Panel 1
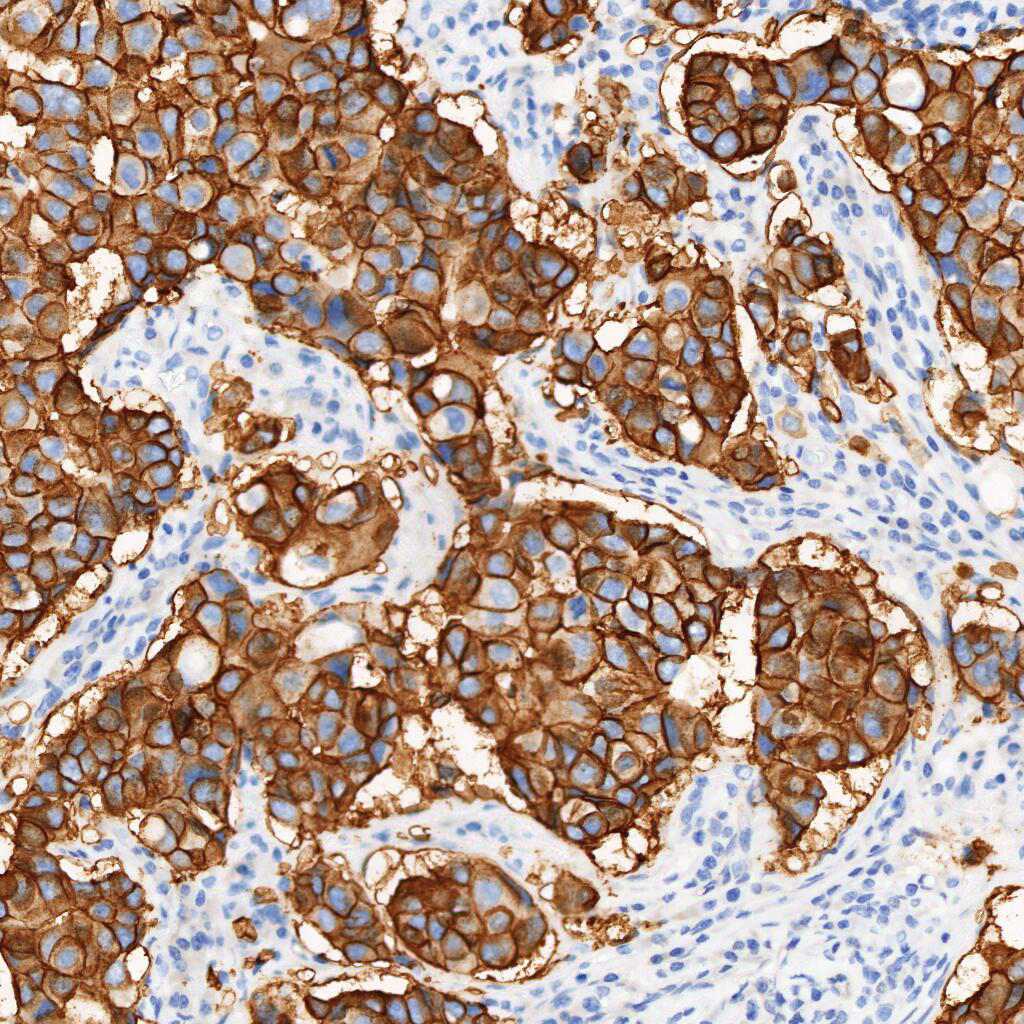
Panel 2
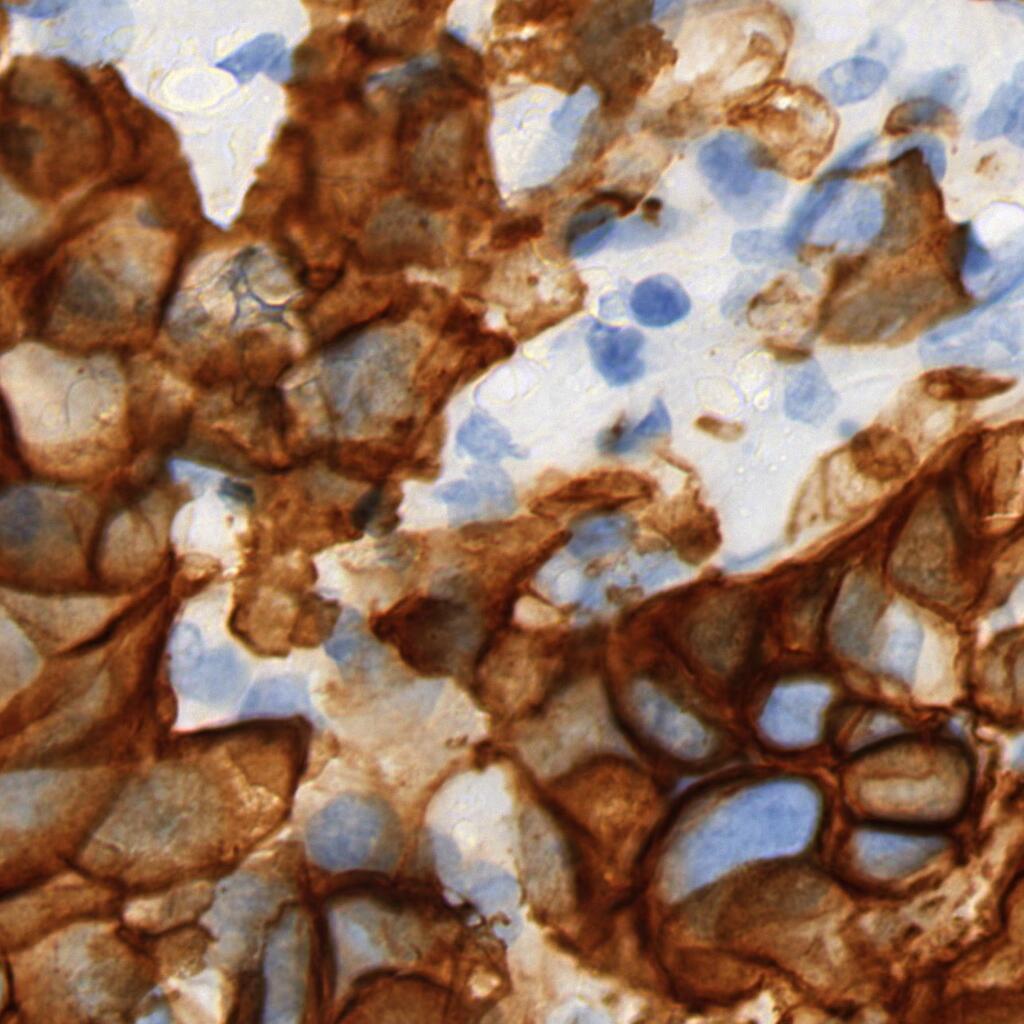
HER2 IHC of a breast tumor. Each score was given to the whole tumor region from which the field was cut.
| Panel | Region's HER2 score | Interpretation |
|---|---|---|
| 1 | 3+ | positive |
| 2 | 3+ | positive |